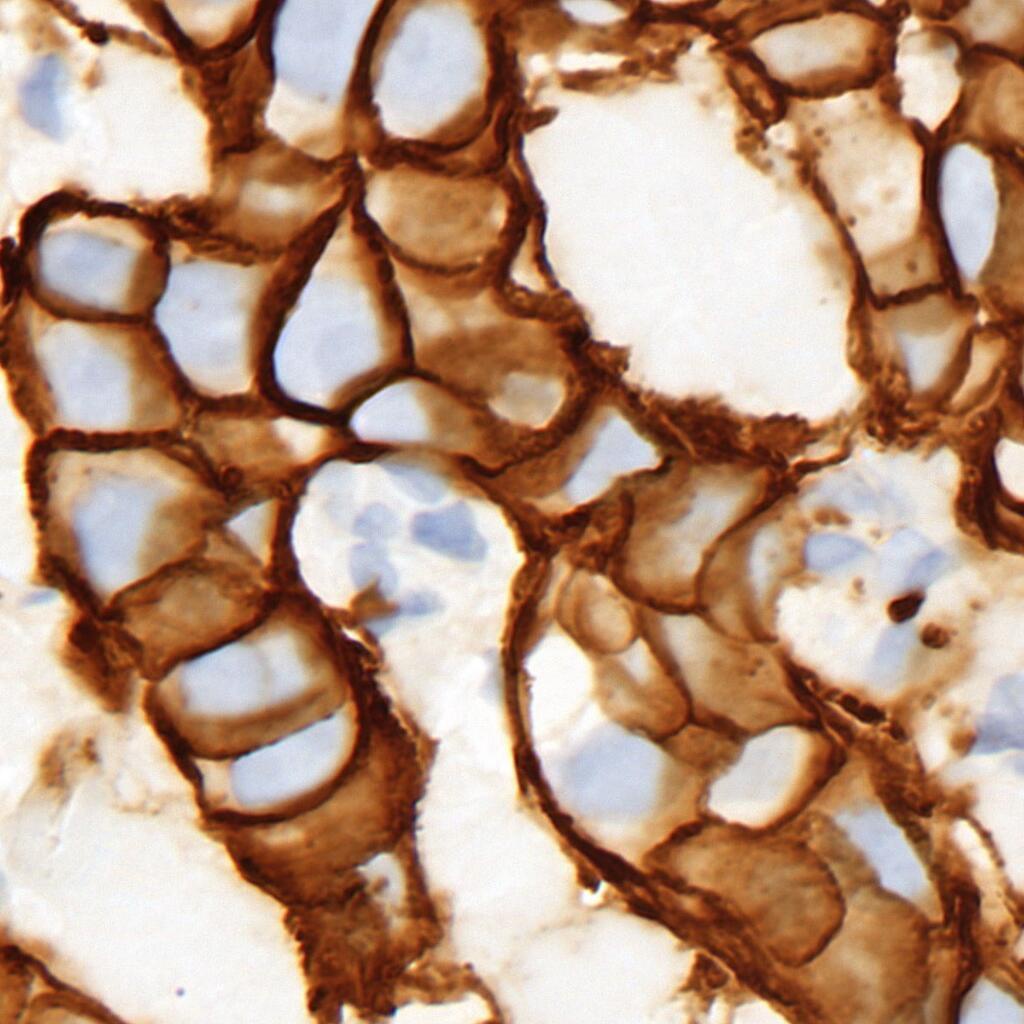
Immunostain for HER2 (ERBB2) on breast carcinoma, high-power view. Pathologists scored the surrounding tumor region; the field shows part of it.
HER2 score of the region: 3+
Interpretation: positive